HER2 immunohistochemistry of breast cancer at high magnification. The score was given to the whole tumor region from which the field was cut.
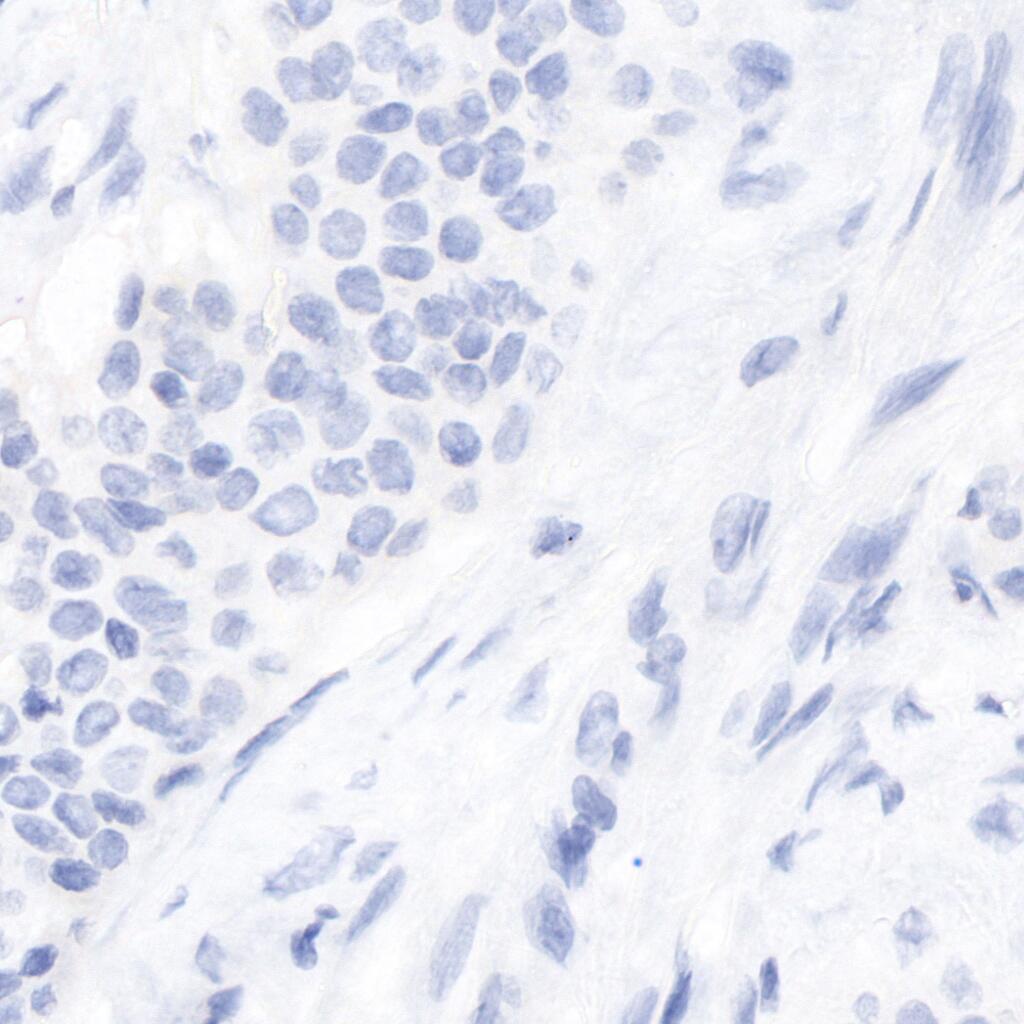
Region's HER2 IHC score: 0
Interpretation: negative